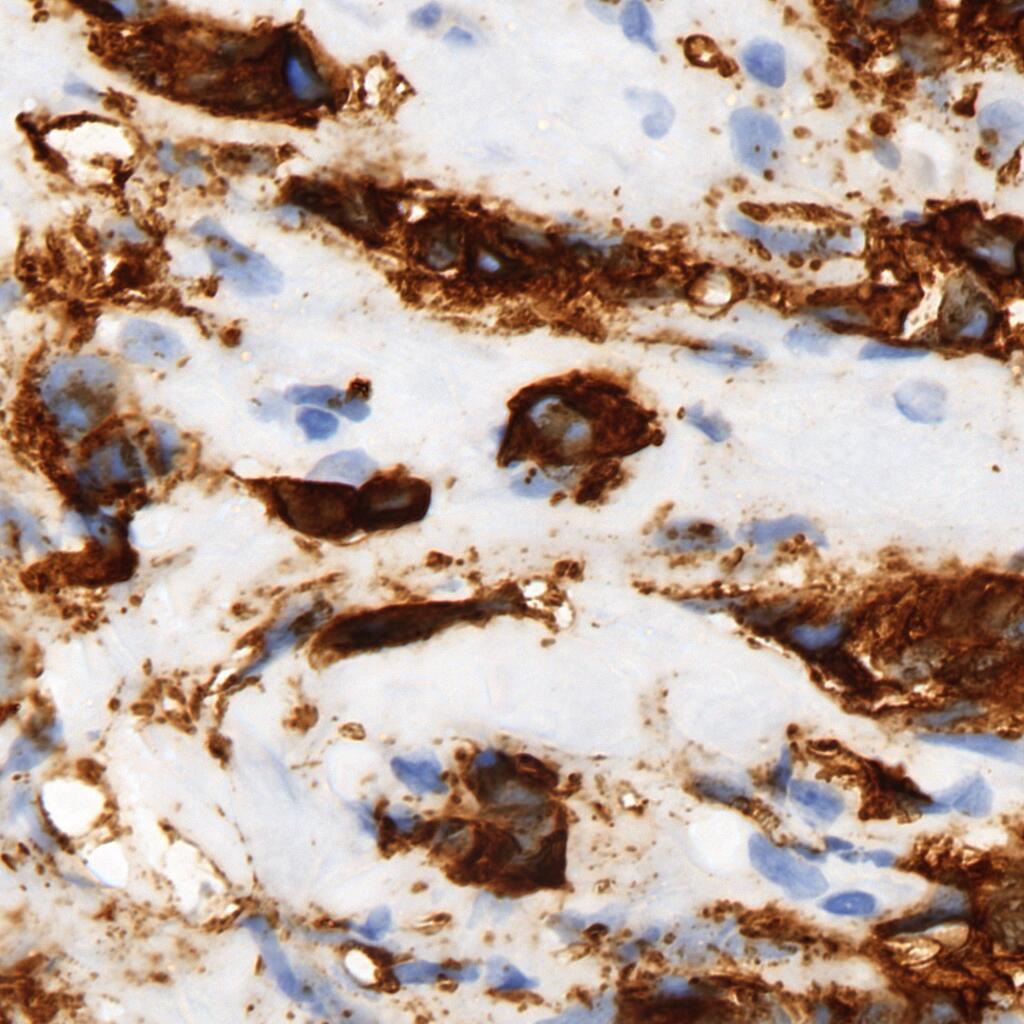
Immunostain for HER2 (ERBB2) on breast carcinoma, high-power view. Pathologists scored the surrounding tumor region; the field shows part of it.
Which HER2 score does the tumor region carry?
The region is positive for HER2 by immunohistochemistry (score 3+).